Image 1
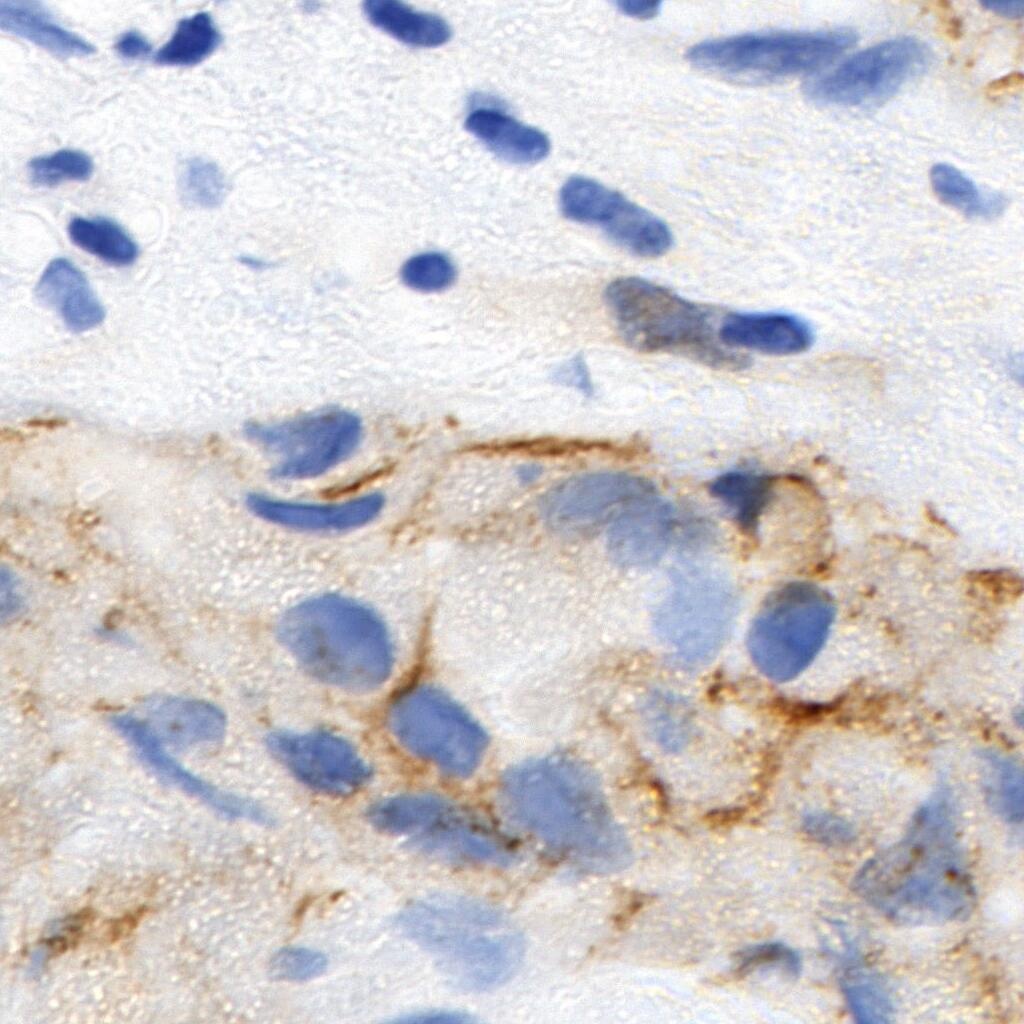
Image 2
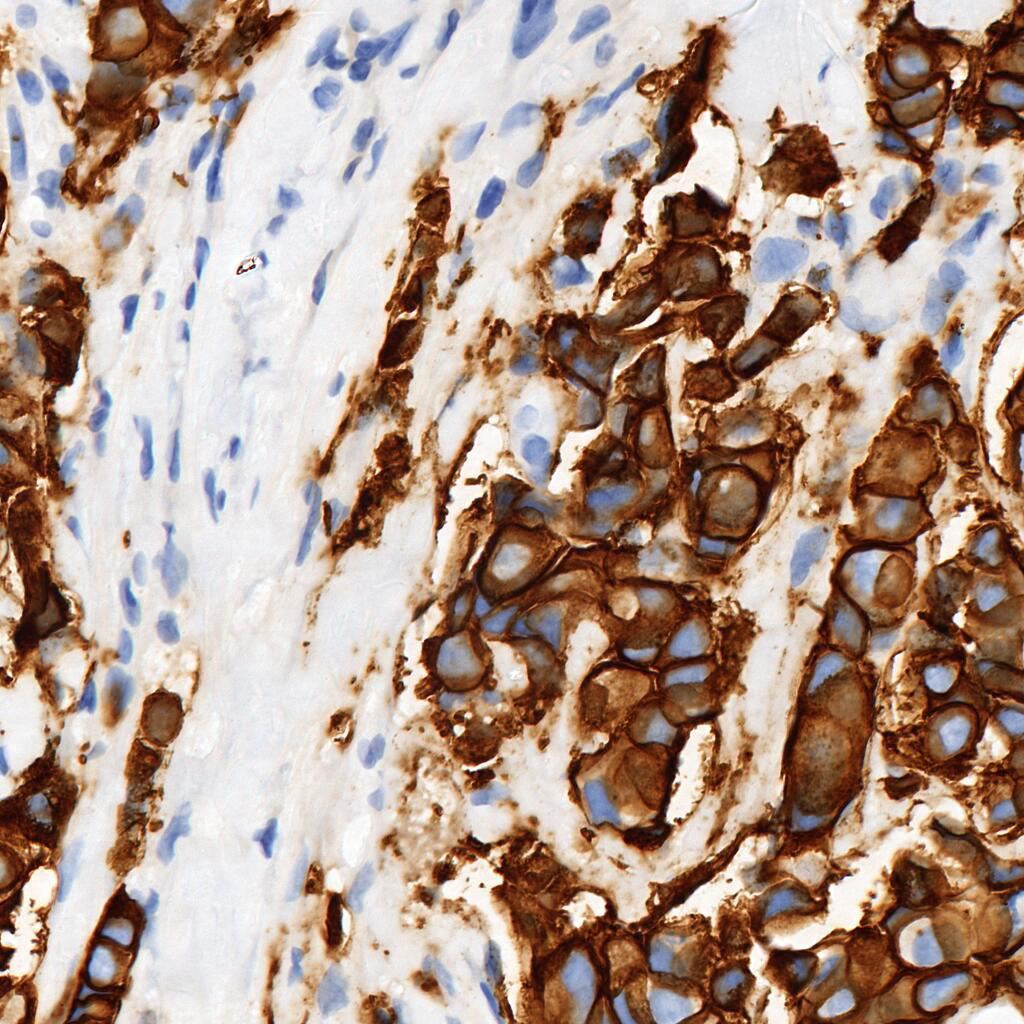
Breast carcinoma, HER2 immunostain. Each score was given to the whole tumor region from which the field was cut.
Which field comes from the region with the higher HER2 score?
The region of Image 2 (3+) scores higher than the region of Image 1 (2+).
Image 1: equivocal.
Image 2: positive.